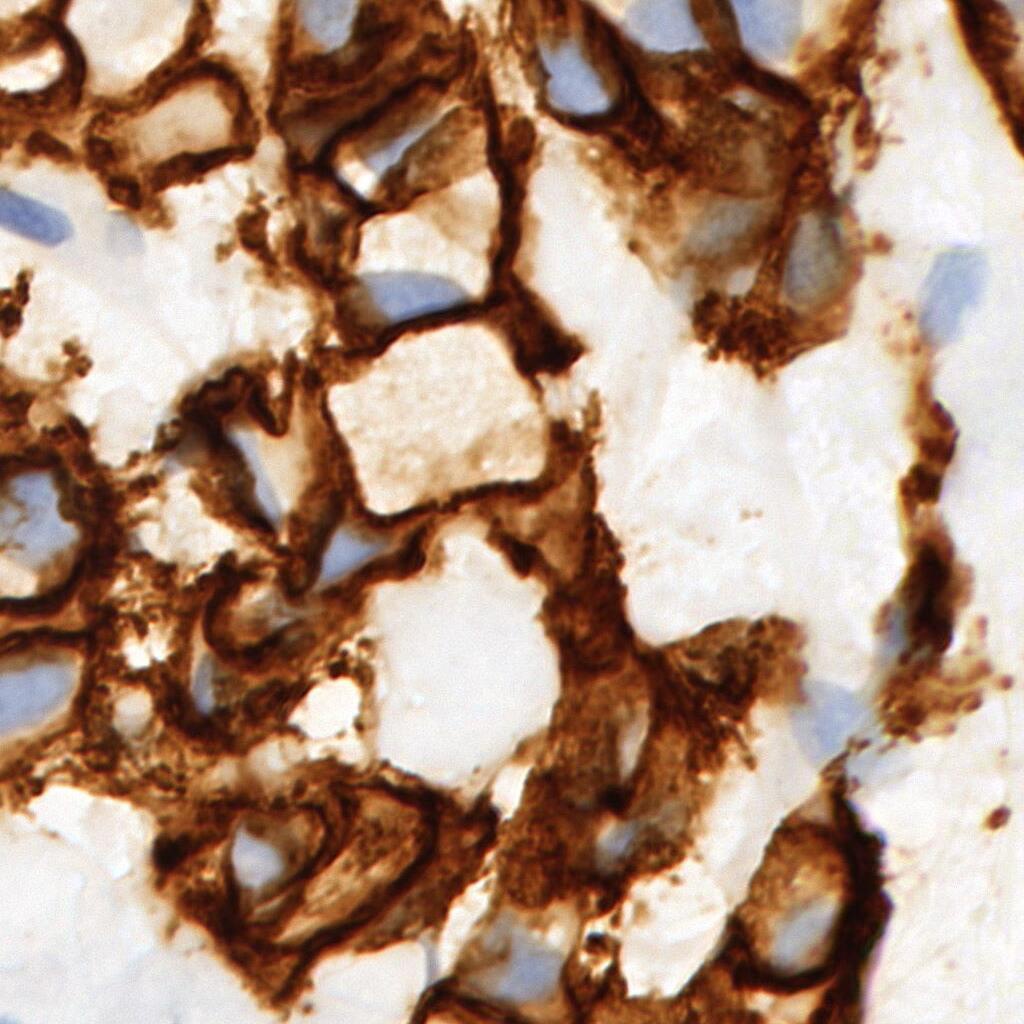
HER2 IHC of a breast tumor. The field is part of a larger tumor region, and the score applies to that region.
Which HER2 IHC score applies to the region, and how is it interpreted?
The region scores 3+, a score defined as intense, complete circumferential membrane staining in over 10% of tumor cells. The result is positive. A patient's HER2 score is read over the whole tumor, not one field.